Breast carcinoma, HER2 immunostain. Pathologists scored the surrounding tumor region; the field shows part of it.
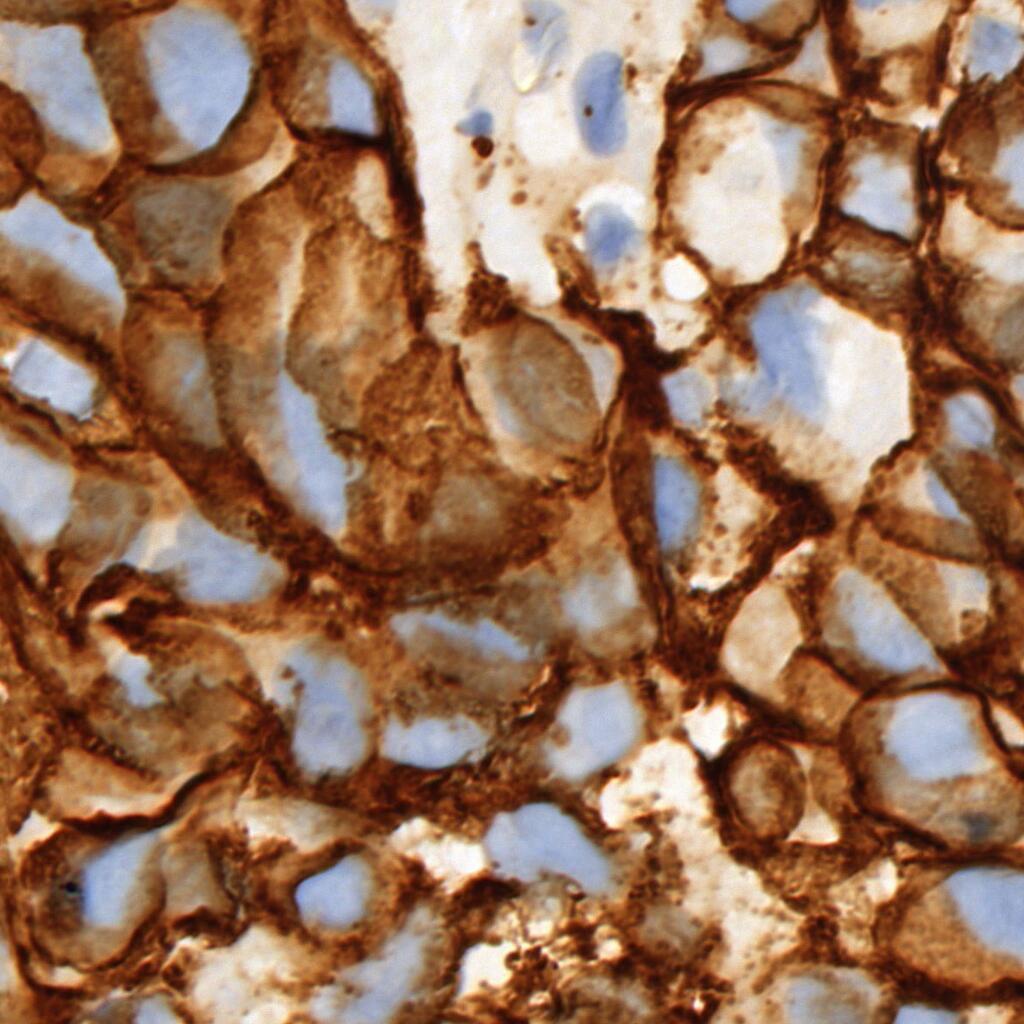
The region is positive for HER2 by immunohistochemistry (score 3+). One field does not decide a patient's score, which is read over all tumor cells in the specimen.